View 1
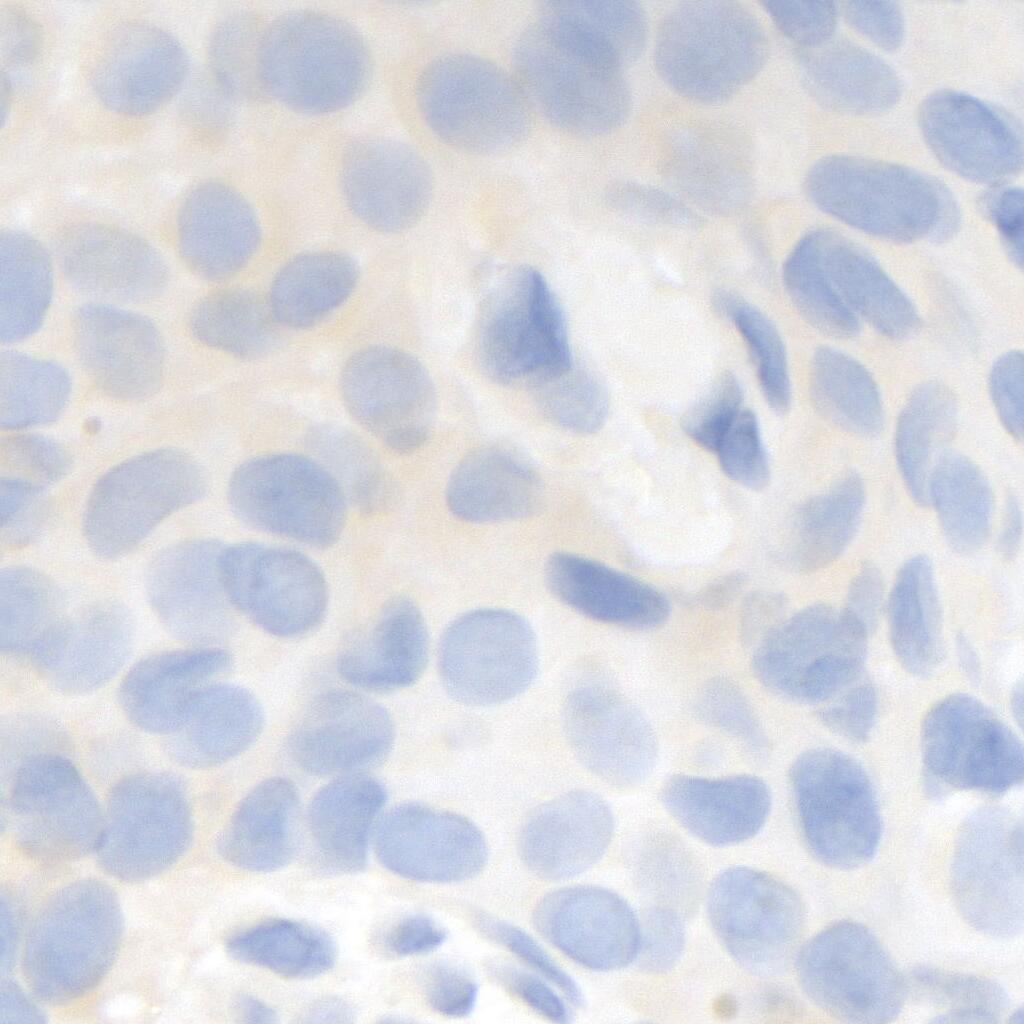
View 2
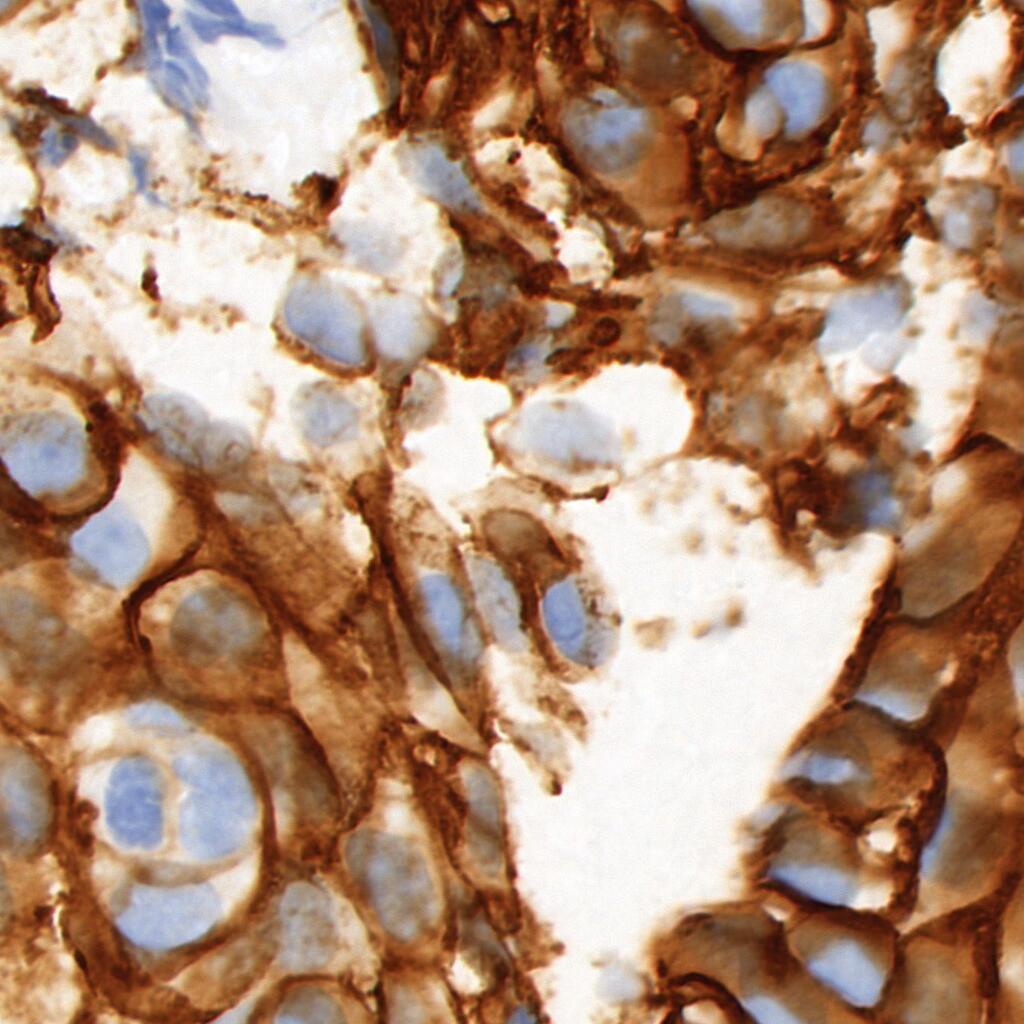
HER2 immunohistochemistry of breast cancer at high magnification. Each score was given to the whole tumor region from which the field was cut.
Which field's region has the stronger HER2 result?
The region of View 2 (3+) scores higher than the region of View 1 (0).
View 1: negative.
View 2: positive.